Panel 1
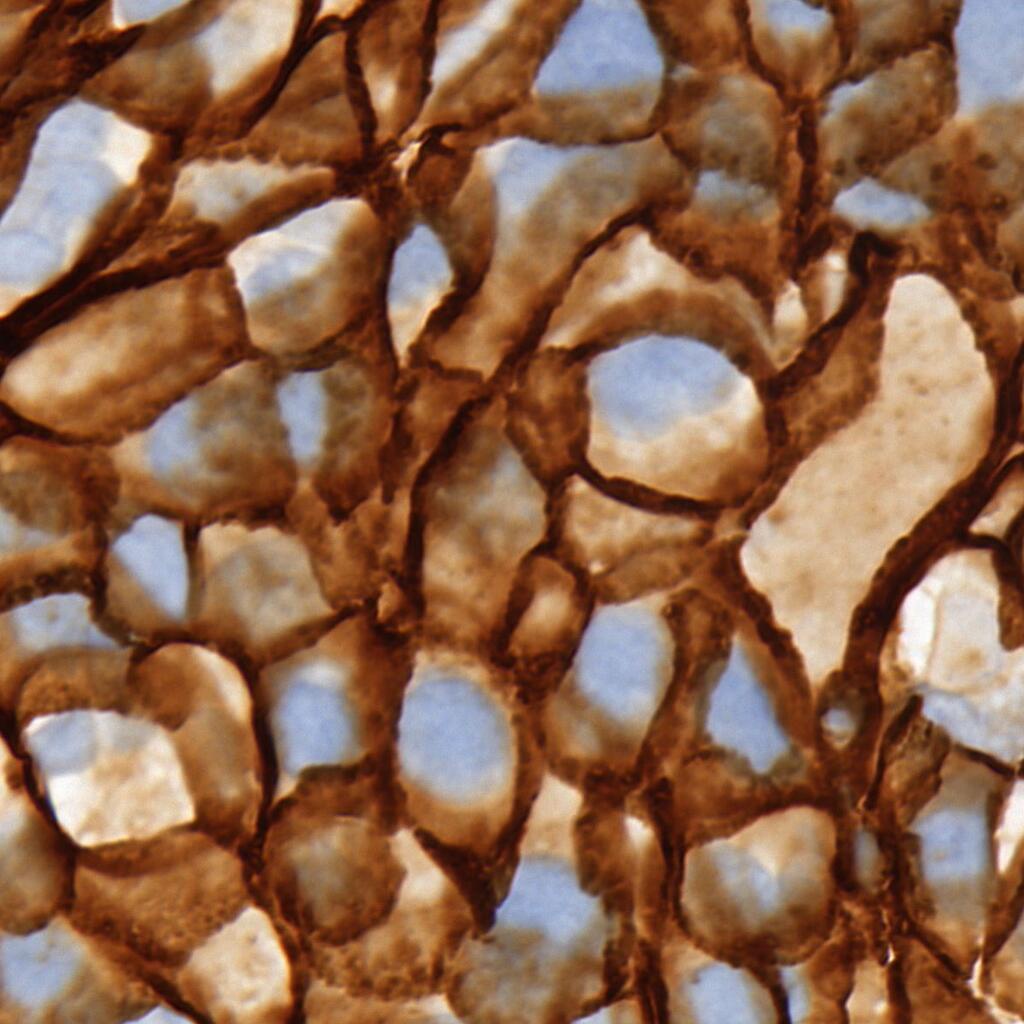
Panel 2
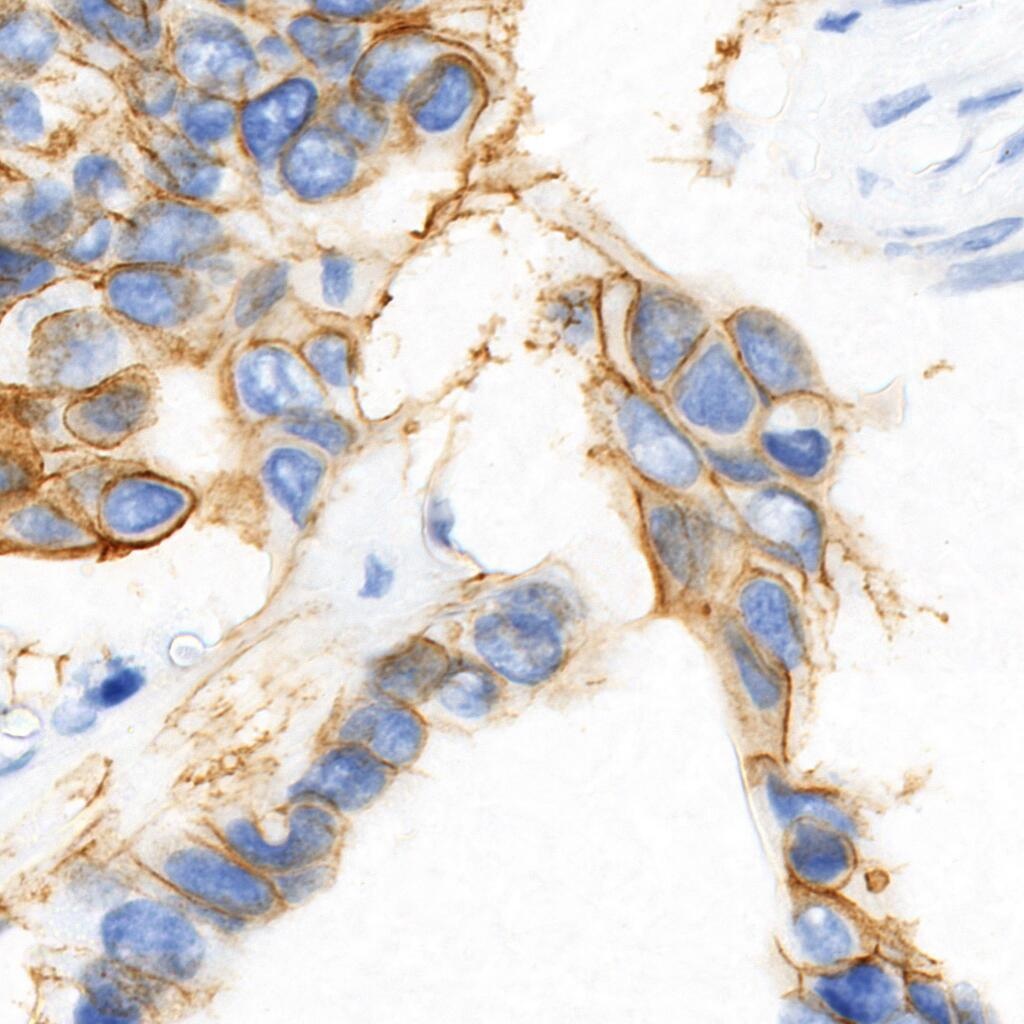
Breast cancer tissue stained for HER2.
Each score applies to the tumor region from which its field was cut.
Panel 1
HER2 score of the region: 3+, positive. This score means strong, complete circumferential membrane staining in more than 10% of tumor cells.
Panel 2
The region is equivocal for HER2 by immunohistochemistry (score 2+).